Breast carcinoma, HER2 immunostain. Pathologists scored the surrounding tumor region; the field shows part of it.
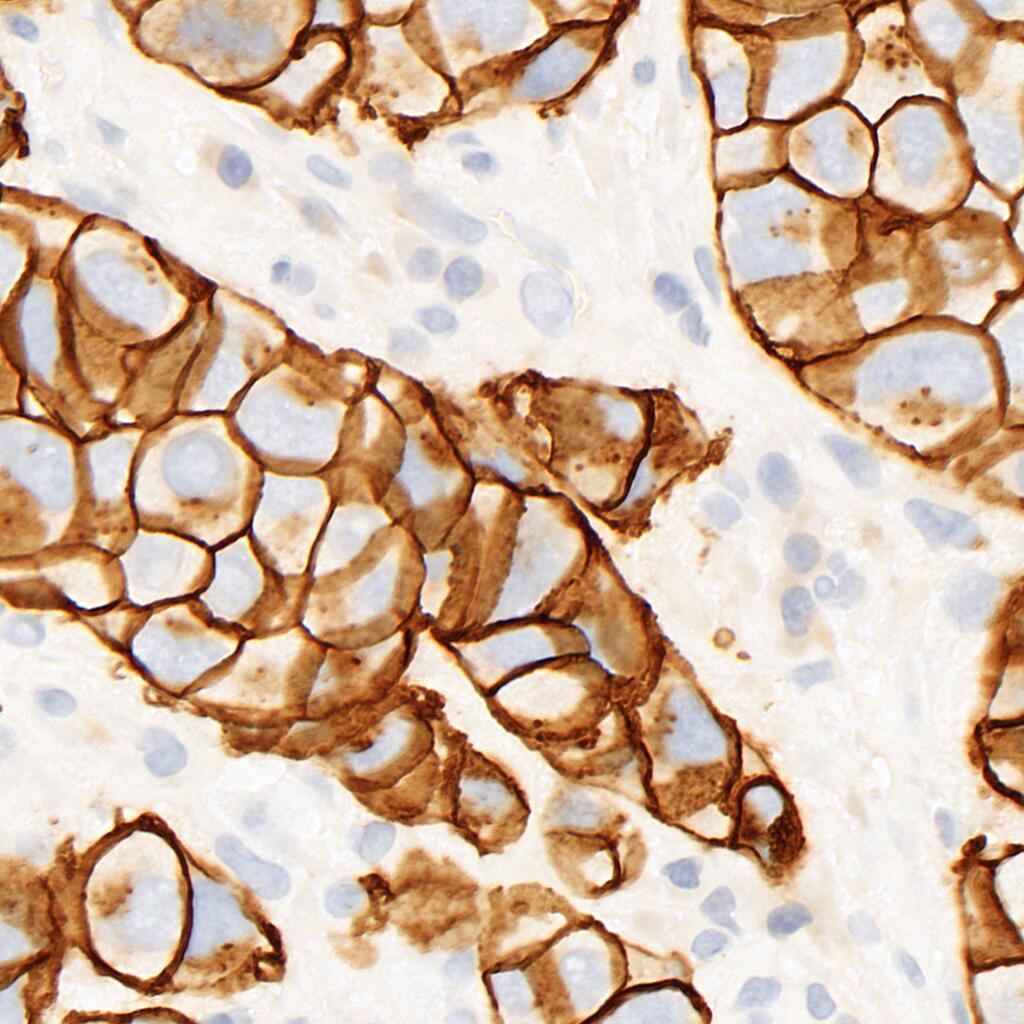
IHC score of the tumor region: 3+
Interpretation: positive